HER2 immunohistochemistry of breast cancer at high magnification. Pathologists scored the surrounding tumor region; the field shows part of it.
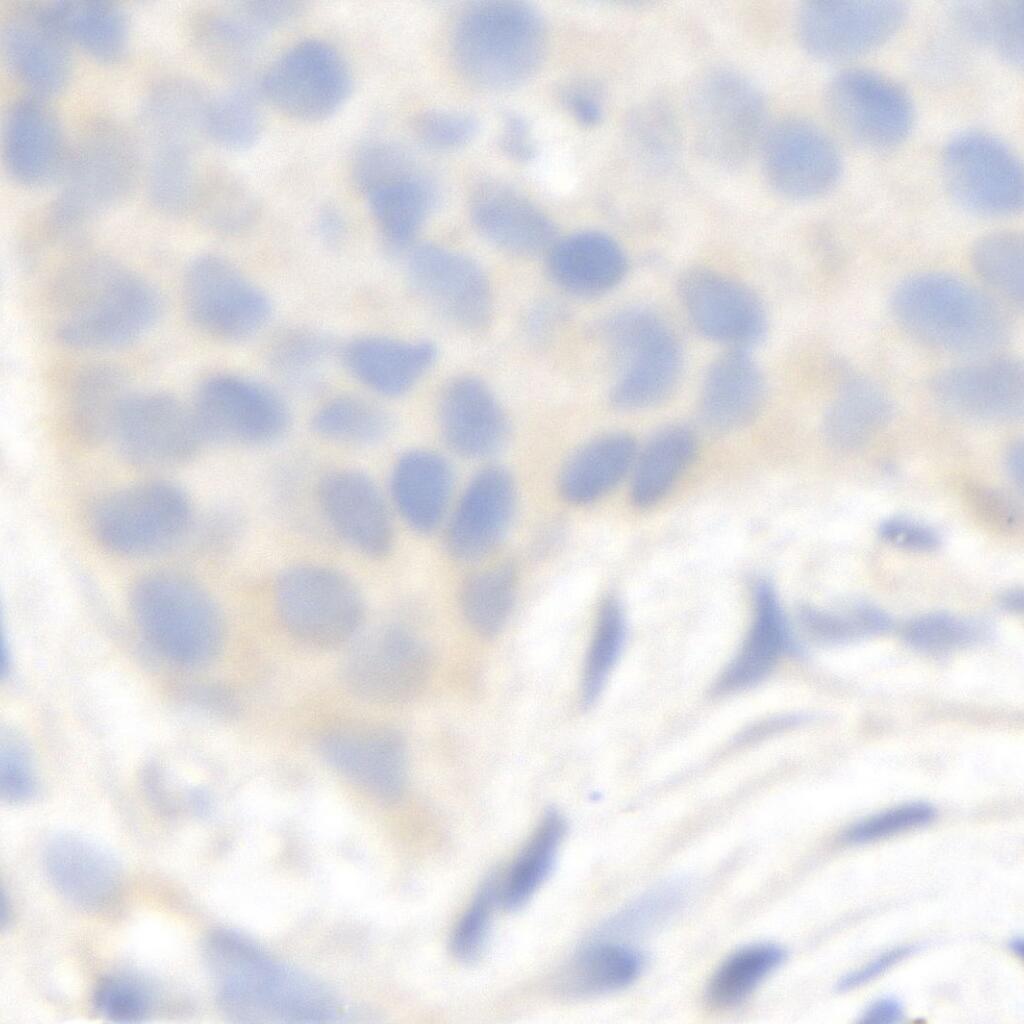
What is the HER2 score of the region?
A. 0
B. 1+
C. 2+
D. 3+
A. 0